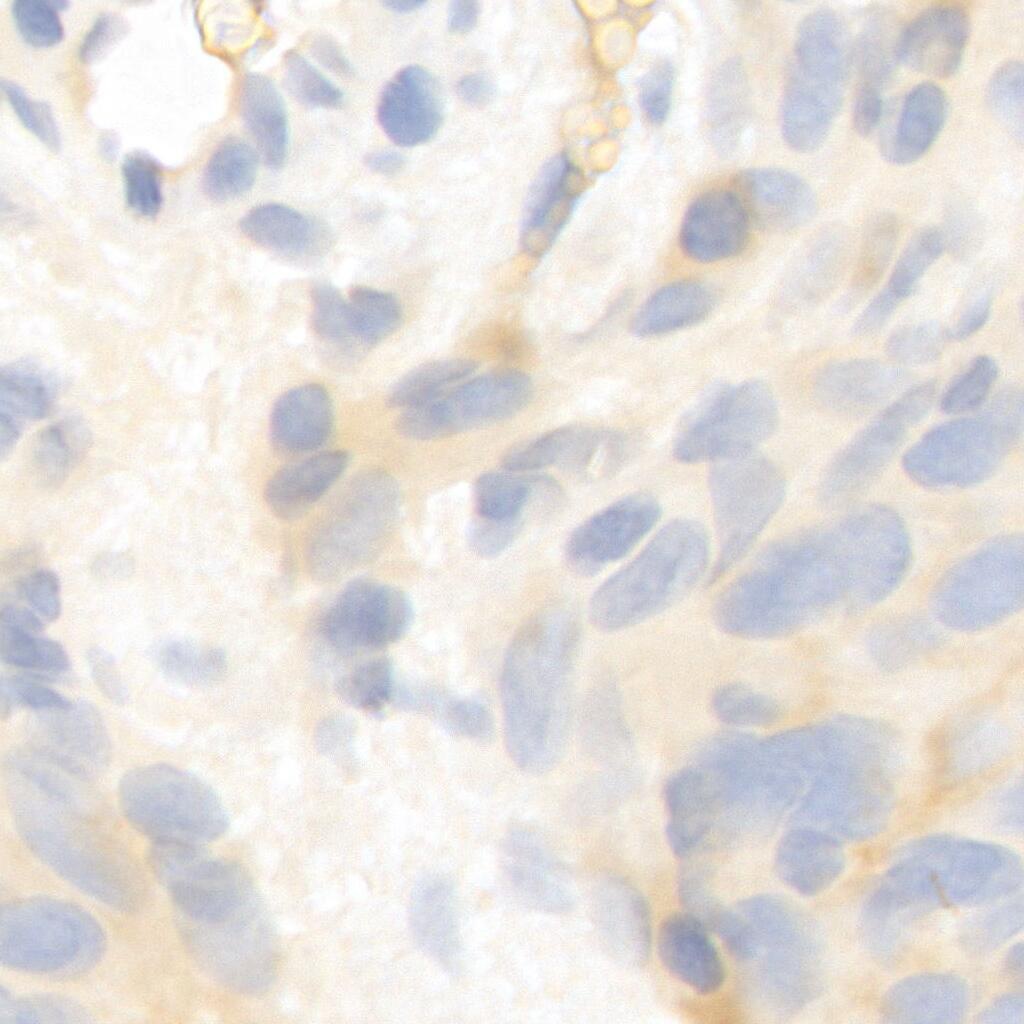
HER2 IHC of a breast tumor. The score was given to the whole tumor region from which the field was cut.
Region's HER2 IHC score: 1+, negative.